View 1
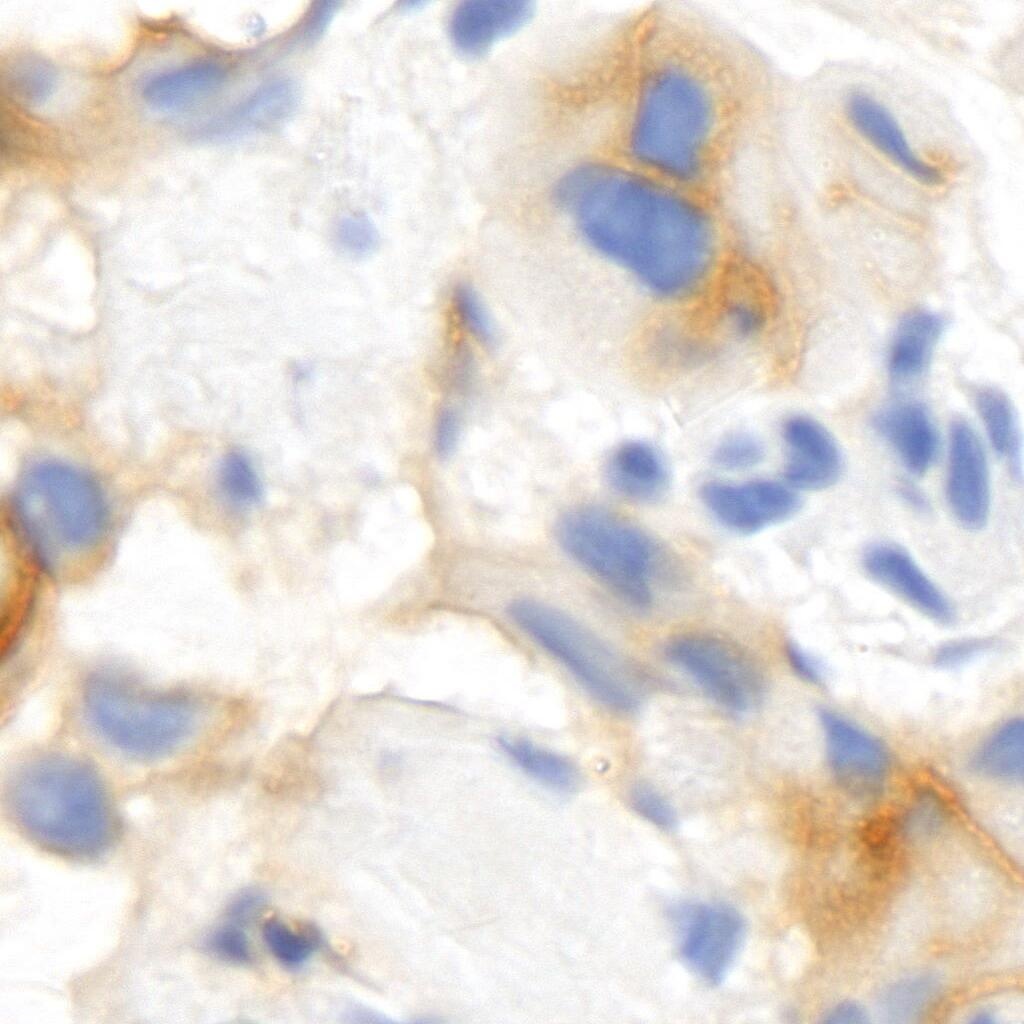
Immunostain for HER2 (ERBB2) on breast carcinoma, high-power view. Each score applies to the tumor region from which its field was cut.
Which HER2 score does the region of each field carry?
HER2 score of the region: 2+ (equivocal).
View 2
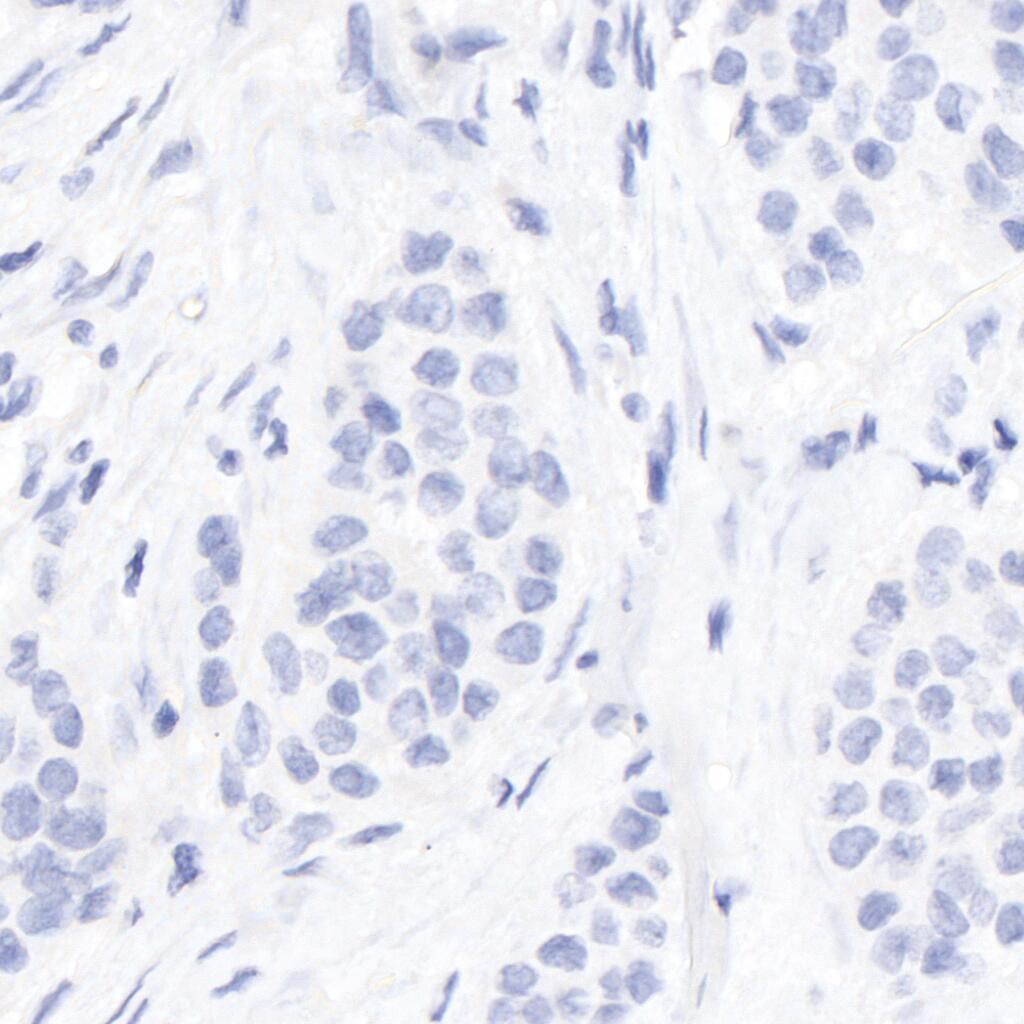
The region is negative for HER2 by immunohistochemistry (score 0).